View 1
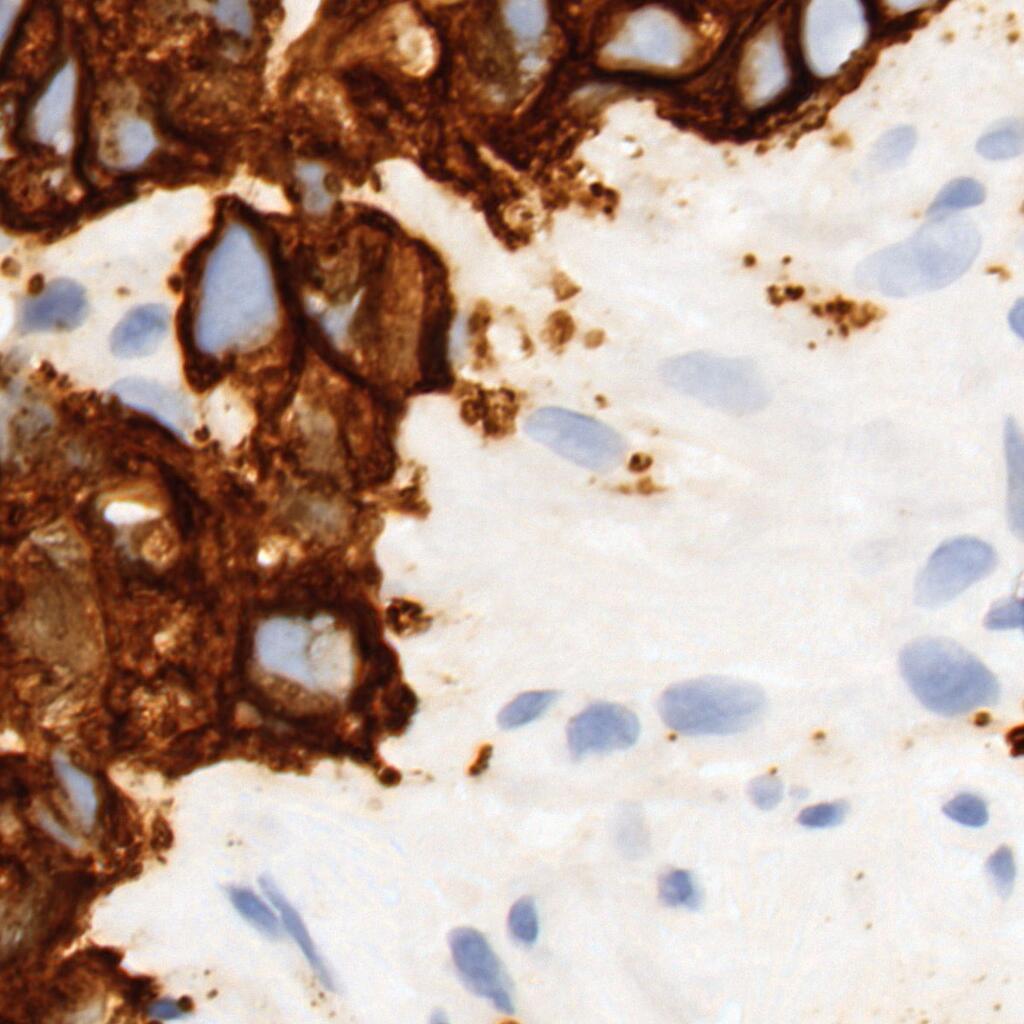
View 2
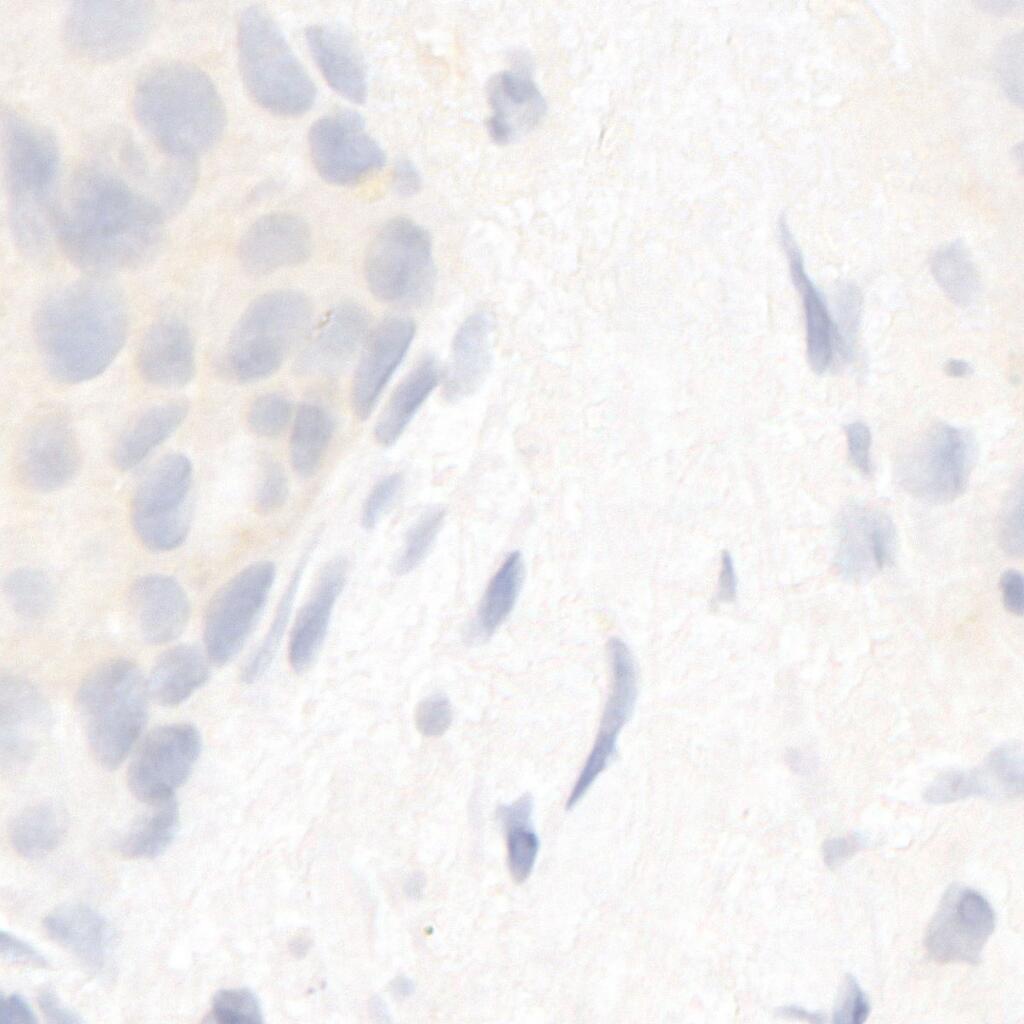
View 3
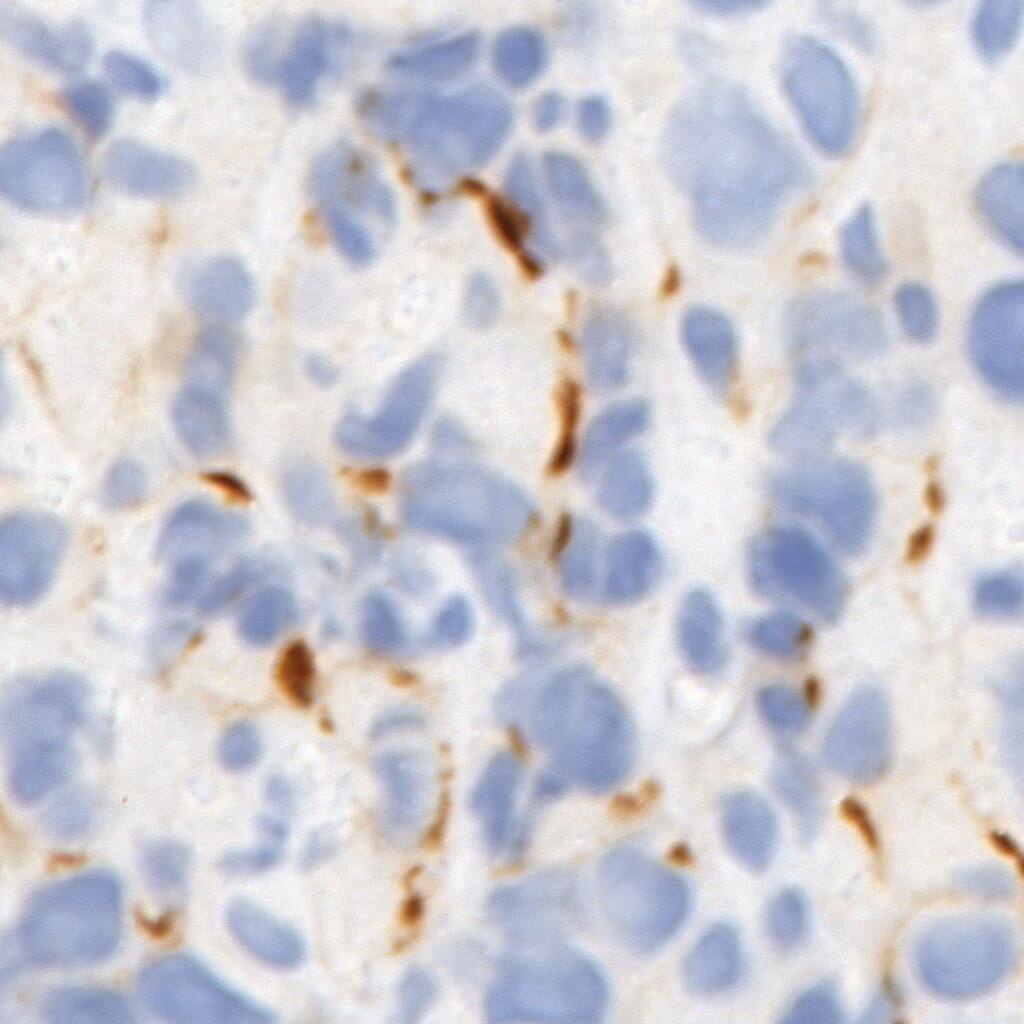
Breast cancer tissue stained for HER2.
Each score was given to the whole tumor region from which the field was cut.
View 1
{"region_her2_ihc_score": "3+", "interpretation": "positive"}
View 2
{"region_her2_score": "0", "interpretation": "negative"}
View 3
{"region_her2_score": "1+", "interpretation": "negative"}